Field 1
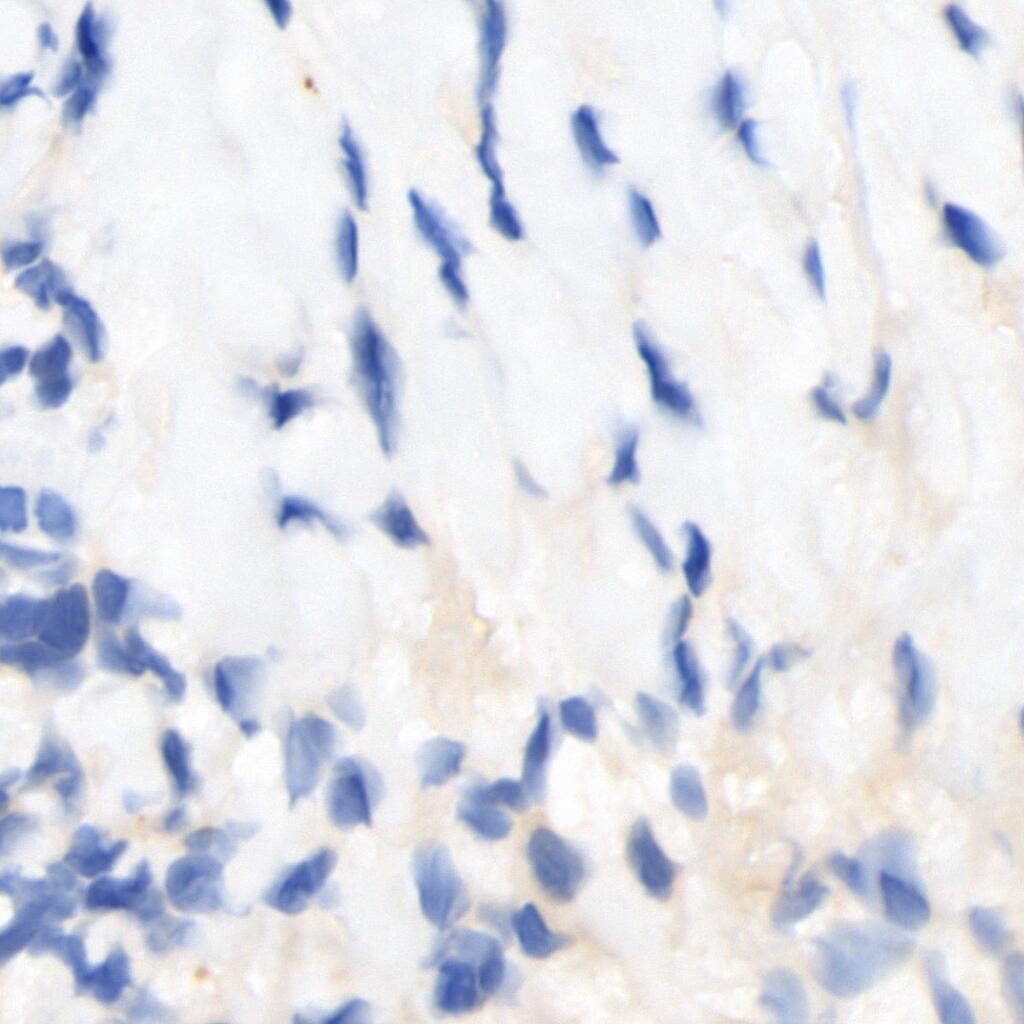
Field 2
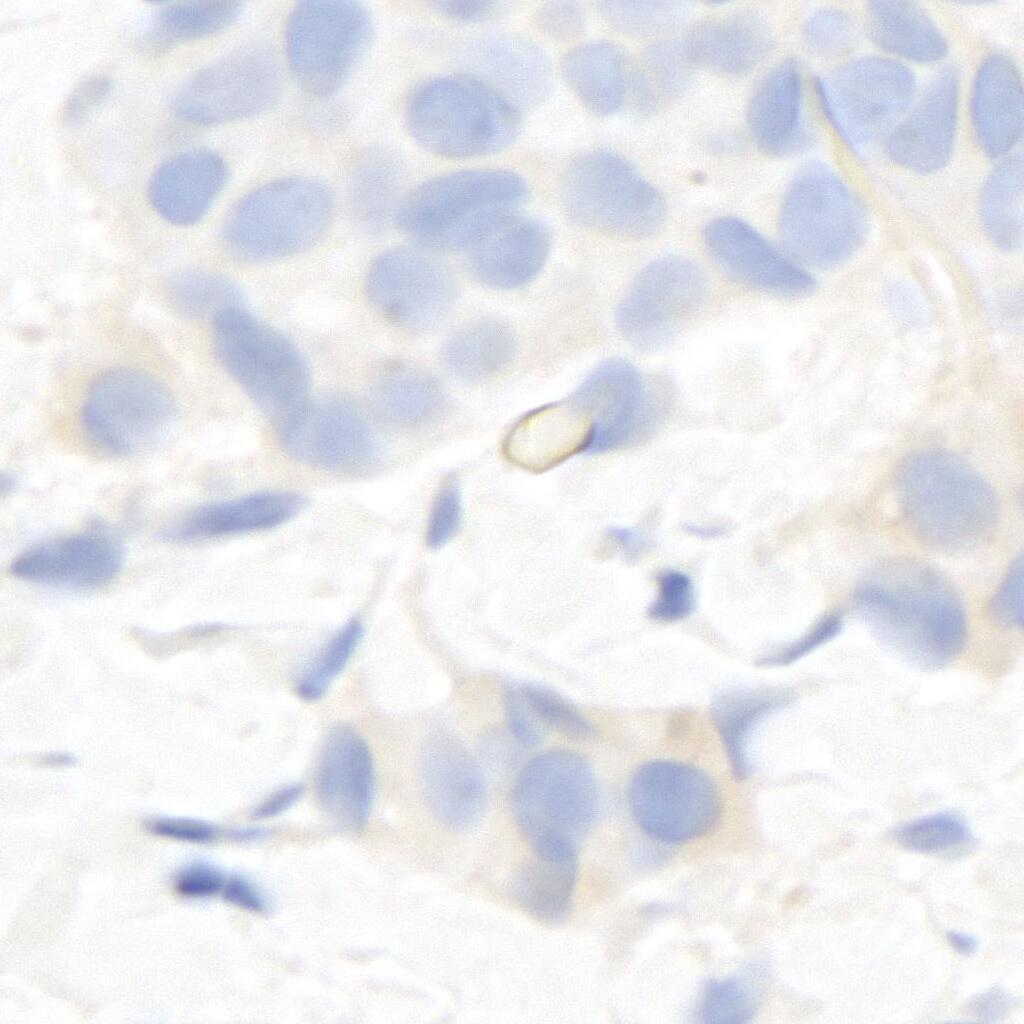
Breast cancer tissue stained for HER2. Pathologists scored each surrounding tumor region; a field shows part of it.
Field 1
The region is negative for HER2 by immunohistochemistry (score 0).
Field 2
The region scores 0, which is negative.